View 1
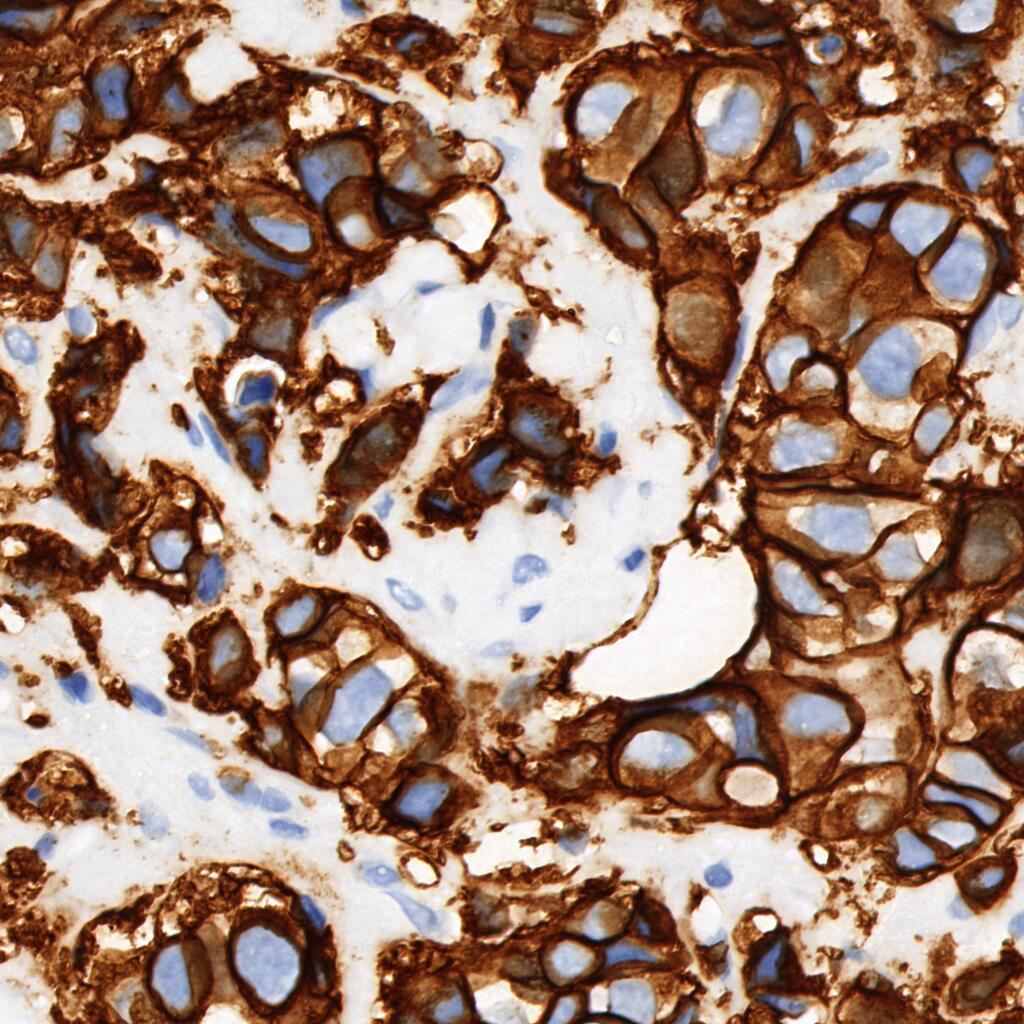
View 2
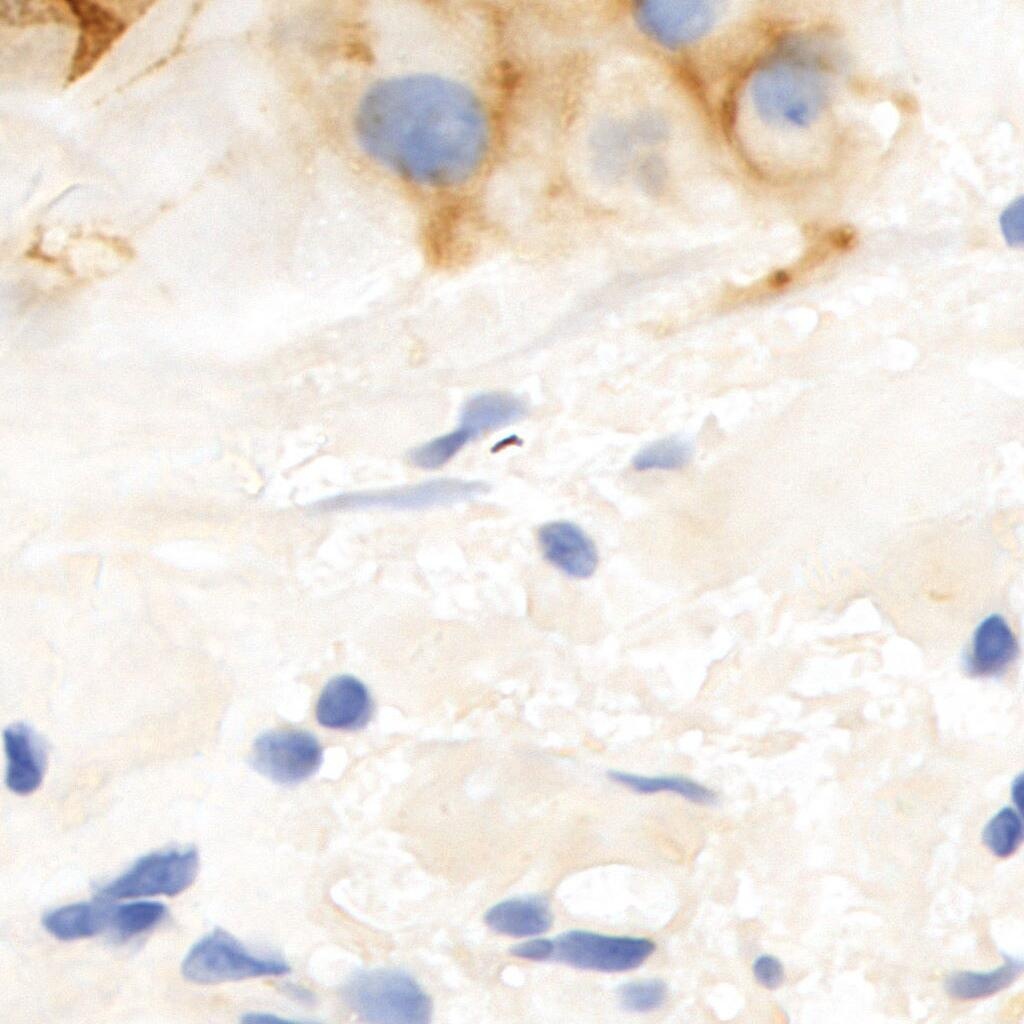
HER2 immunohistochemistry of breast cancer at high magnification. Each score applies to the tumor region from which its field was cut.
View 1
{"region_her2_score": "3+", "interpretation": "positive"}
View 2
{"region_her2_ihc_score": "2+", "interpretation": "equivocal"}